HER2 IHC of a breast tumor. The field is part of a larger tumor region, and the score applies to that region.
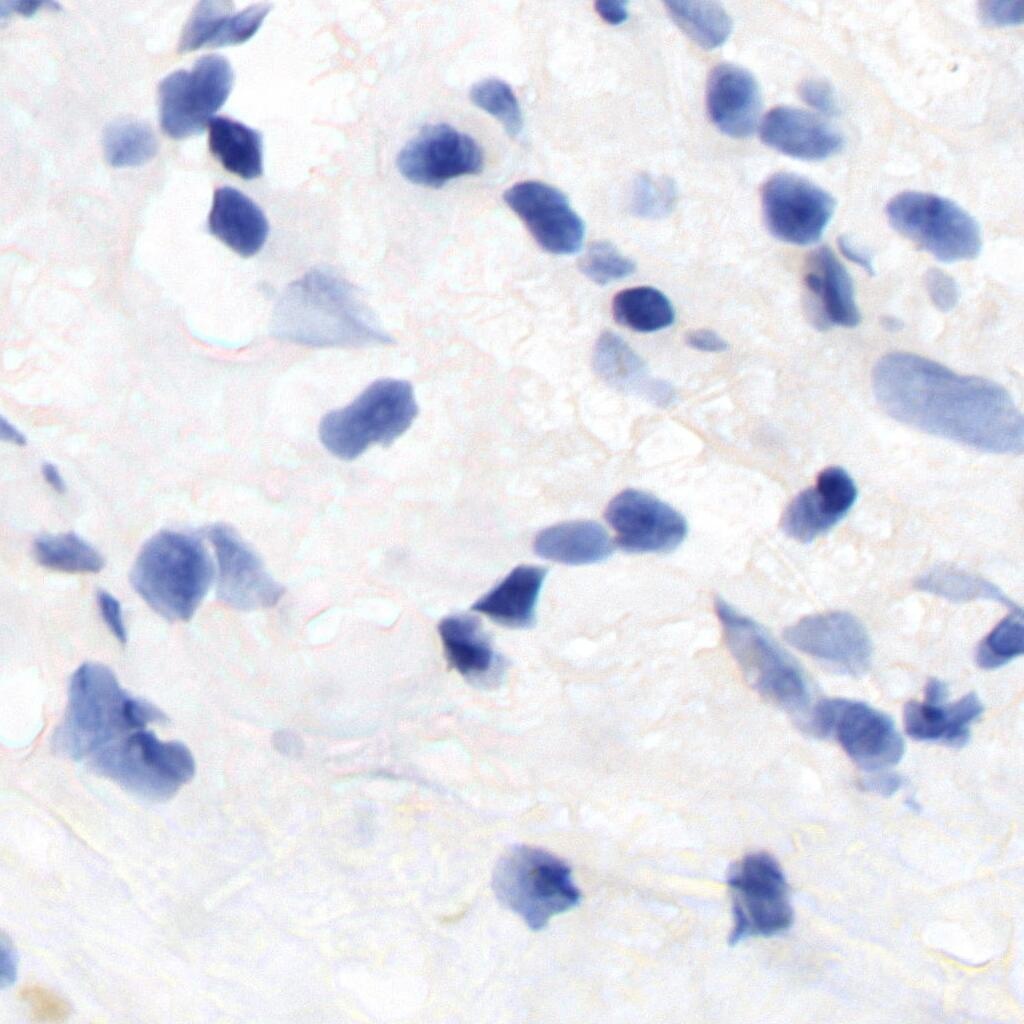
{"region_her2_ihc_score": "0", "interpretation": "negative"}